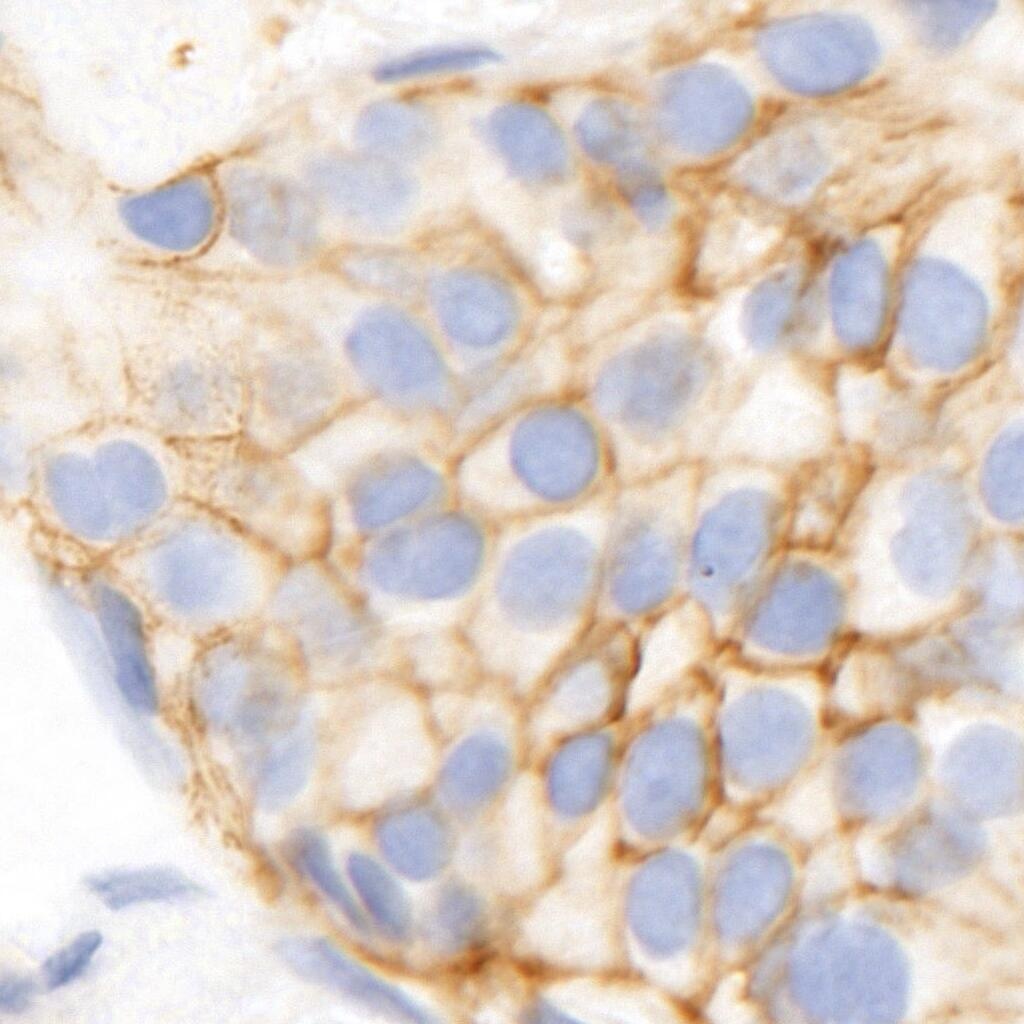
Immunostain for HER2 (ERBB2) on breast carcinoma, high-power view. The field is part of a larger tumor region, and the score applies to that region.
IHC score of the tumor region: 2+
Interpretation: equivocal. In situ hybridization is needed.